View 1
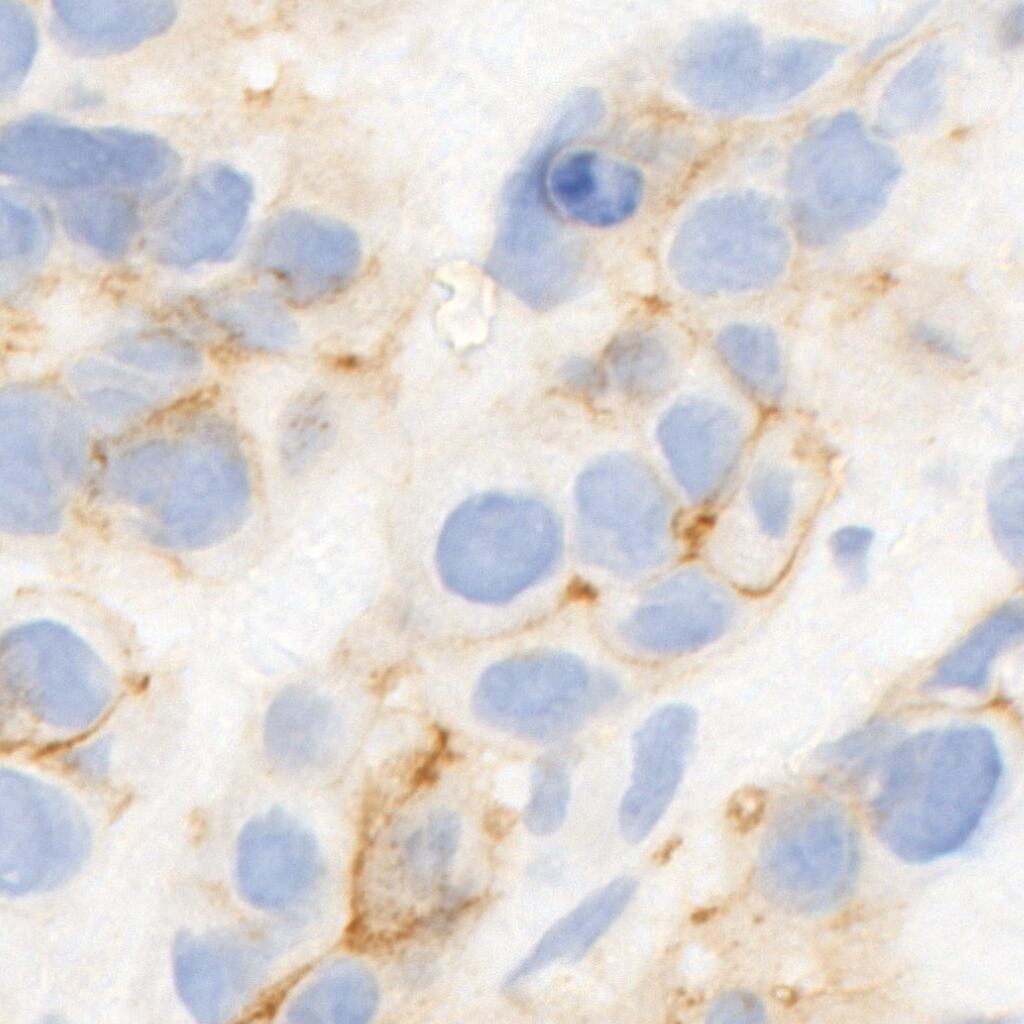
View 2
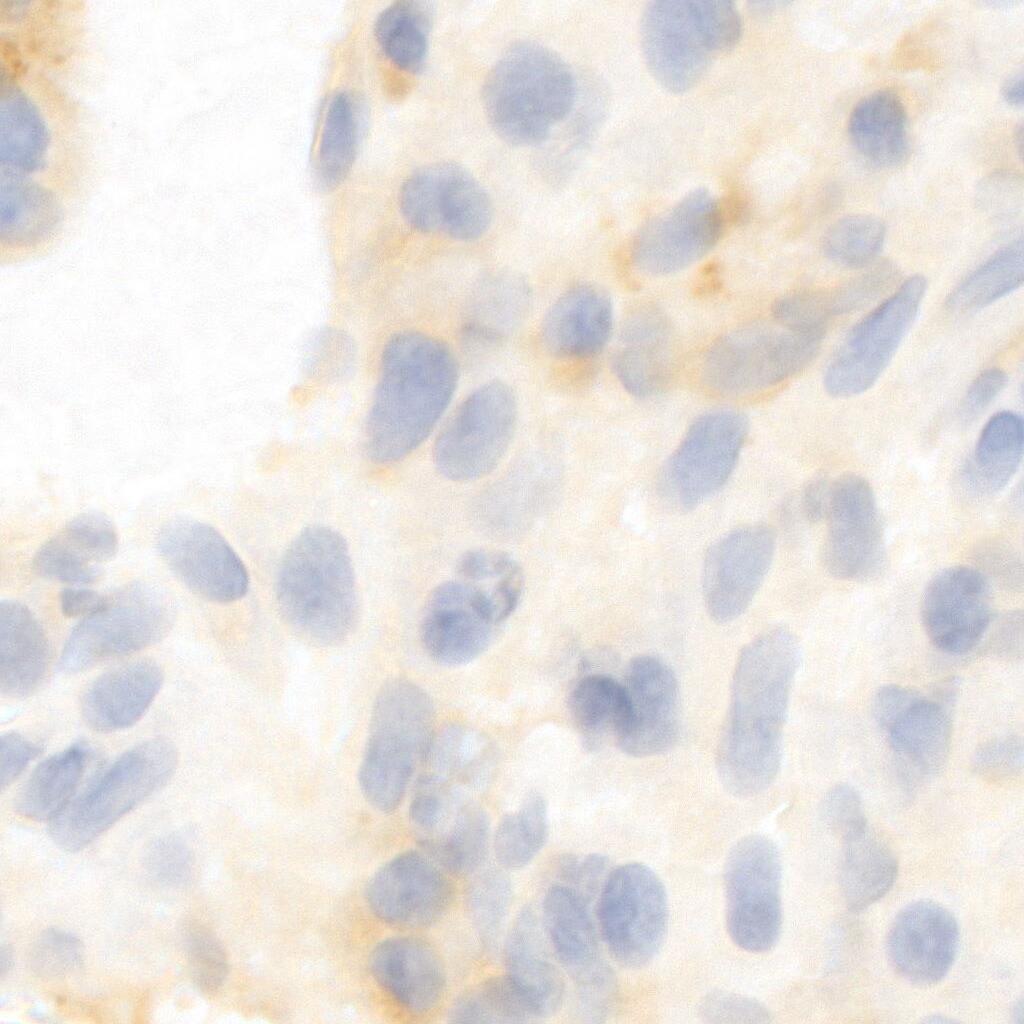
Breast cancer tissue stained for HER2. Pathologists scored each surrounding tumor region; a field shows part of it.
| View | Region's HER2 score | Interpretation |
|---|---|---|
| 1 | 1+ | negative |
| 2 | 1+ | negative |